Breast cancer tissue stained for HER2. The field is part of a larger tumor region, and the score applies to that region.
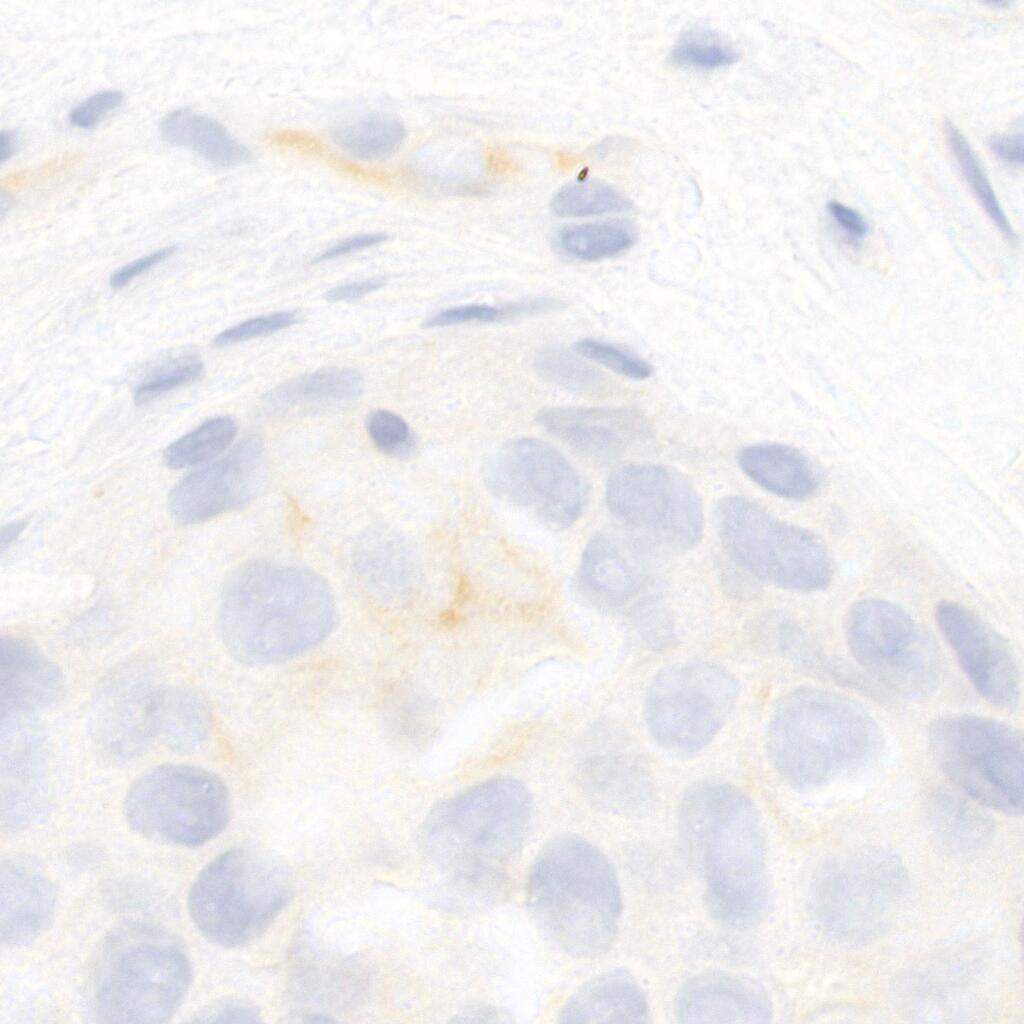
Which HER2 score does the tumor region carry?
HER2 score of the region: 0 (negative).